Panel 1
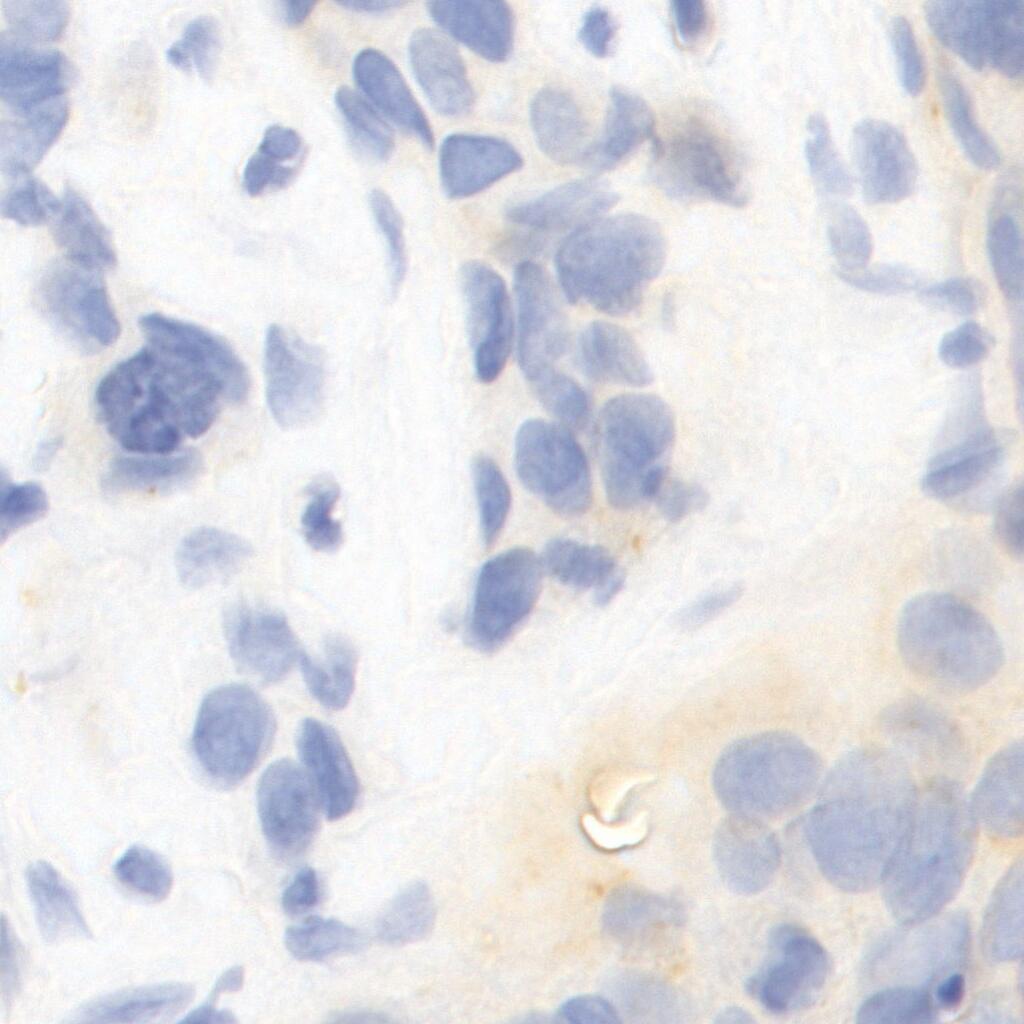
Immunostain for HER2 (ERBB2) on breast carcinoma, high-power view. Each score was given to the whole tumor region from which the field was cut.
{"region_her2_ihc_score": "0", "interpretation": "negative"}
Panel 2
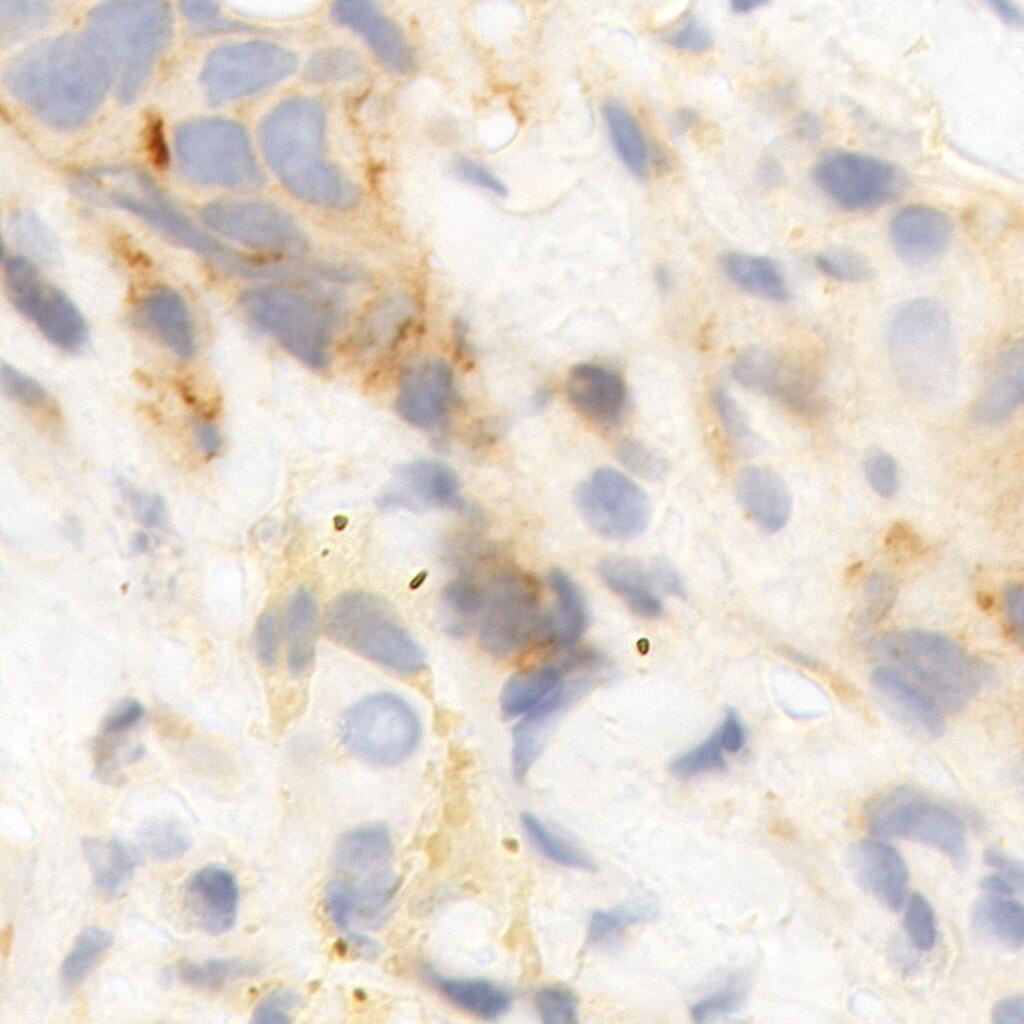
{"region_her2_ihc_score": "1+", "interpretation": "negative"}